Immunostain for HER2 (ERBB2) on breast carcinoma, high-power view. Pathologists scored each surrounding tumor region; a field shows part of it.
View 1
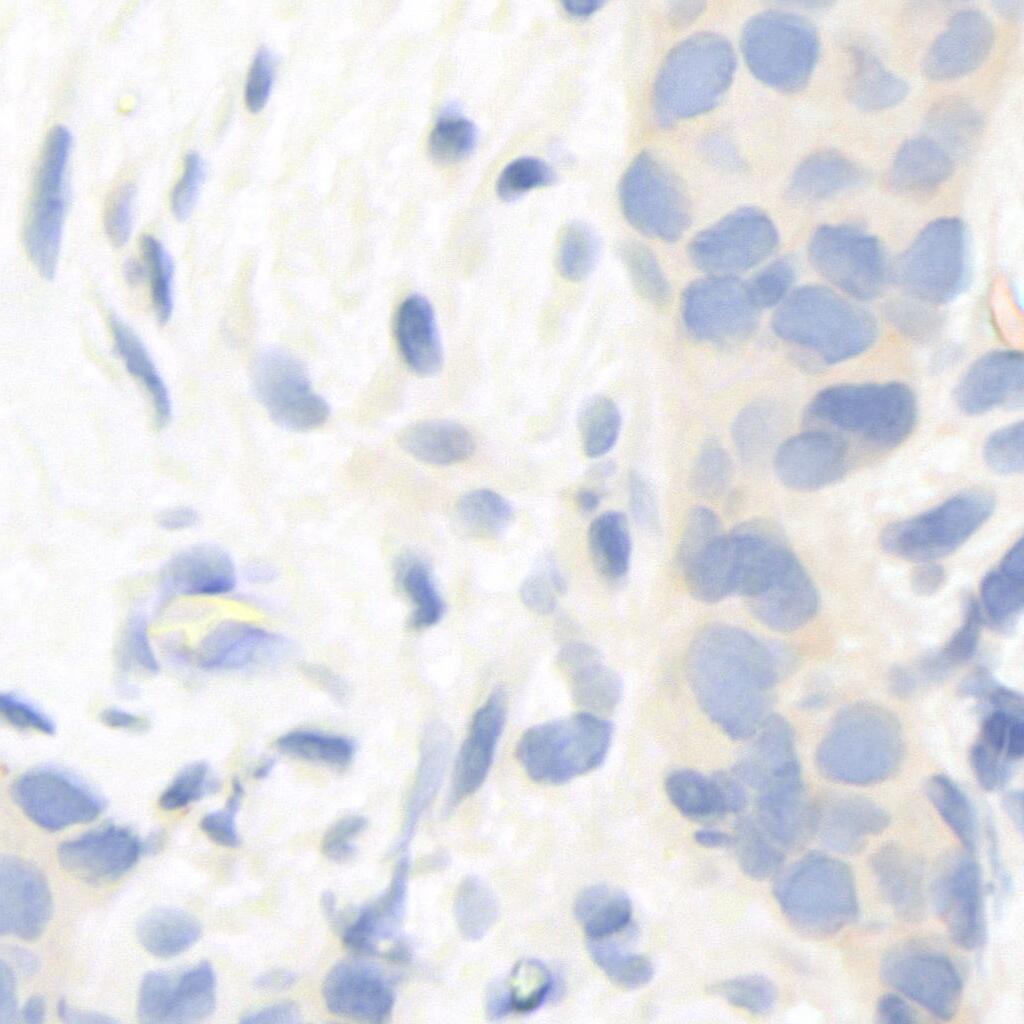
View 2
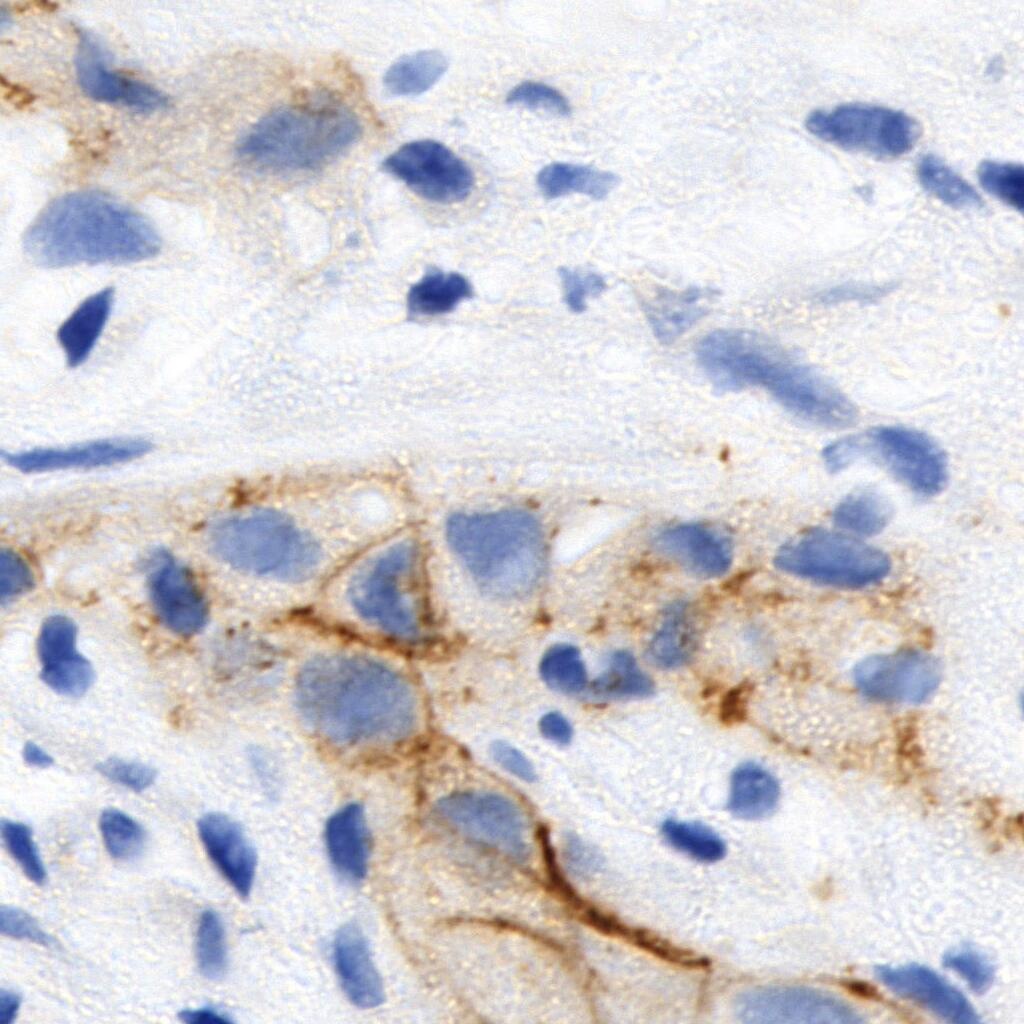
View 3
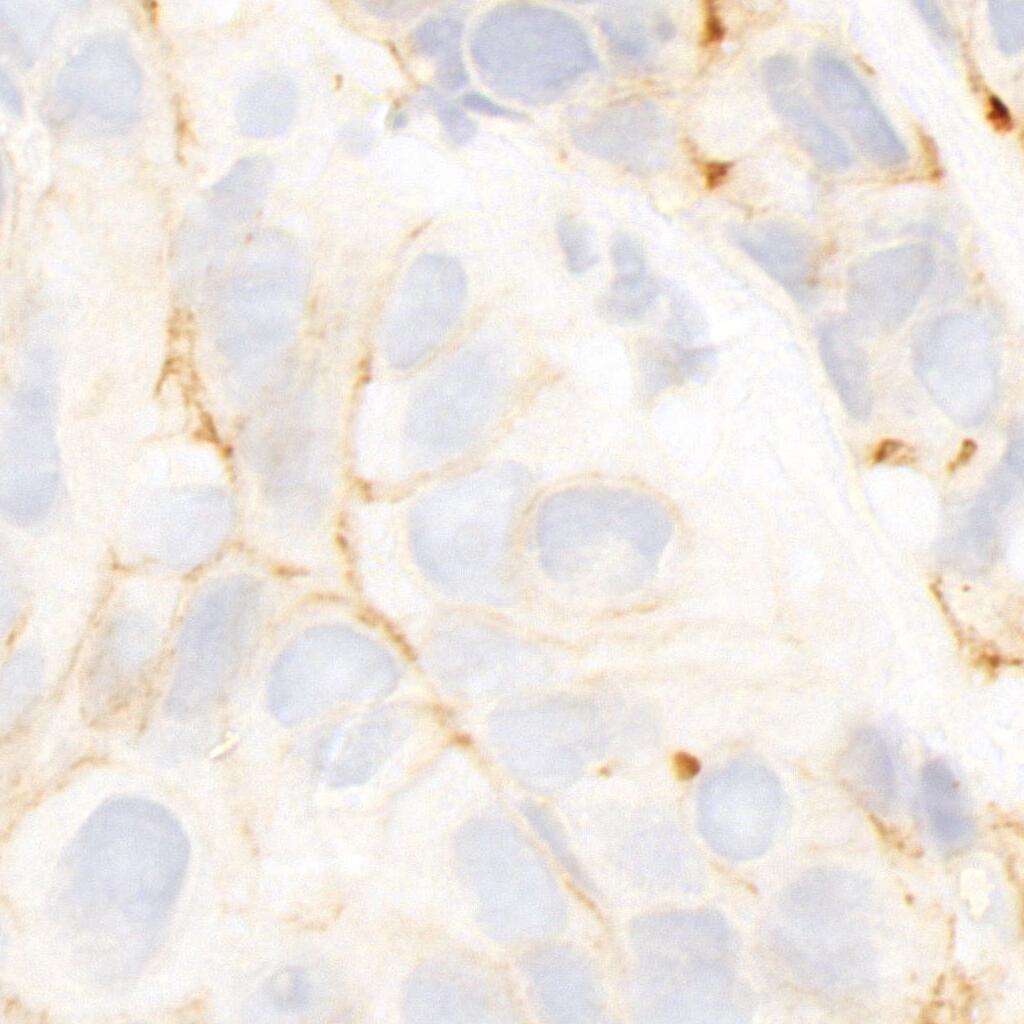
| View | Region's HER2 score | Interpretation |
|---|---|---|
| 1 | 0 | negative |
| 2 | 2+ | equivocal |
| 3 | 1+ | negative |